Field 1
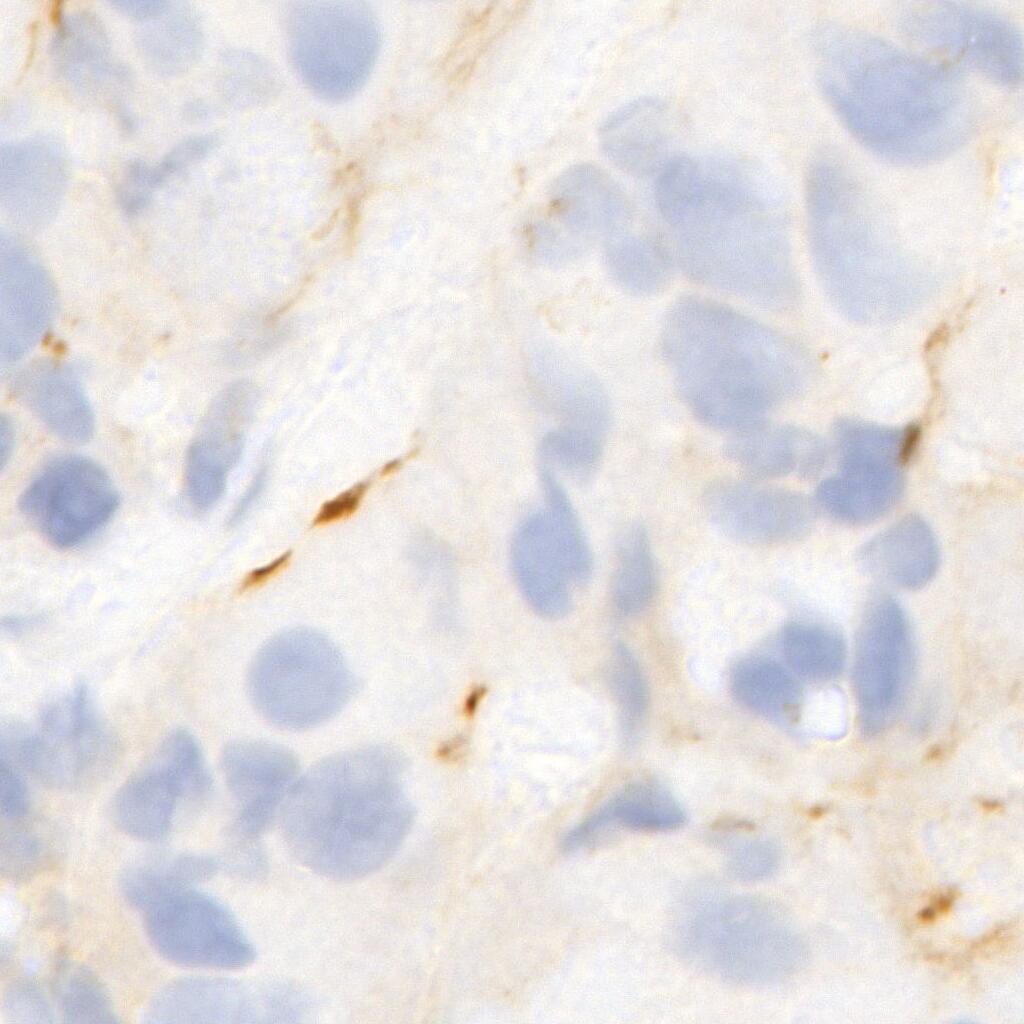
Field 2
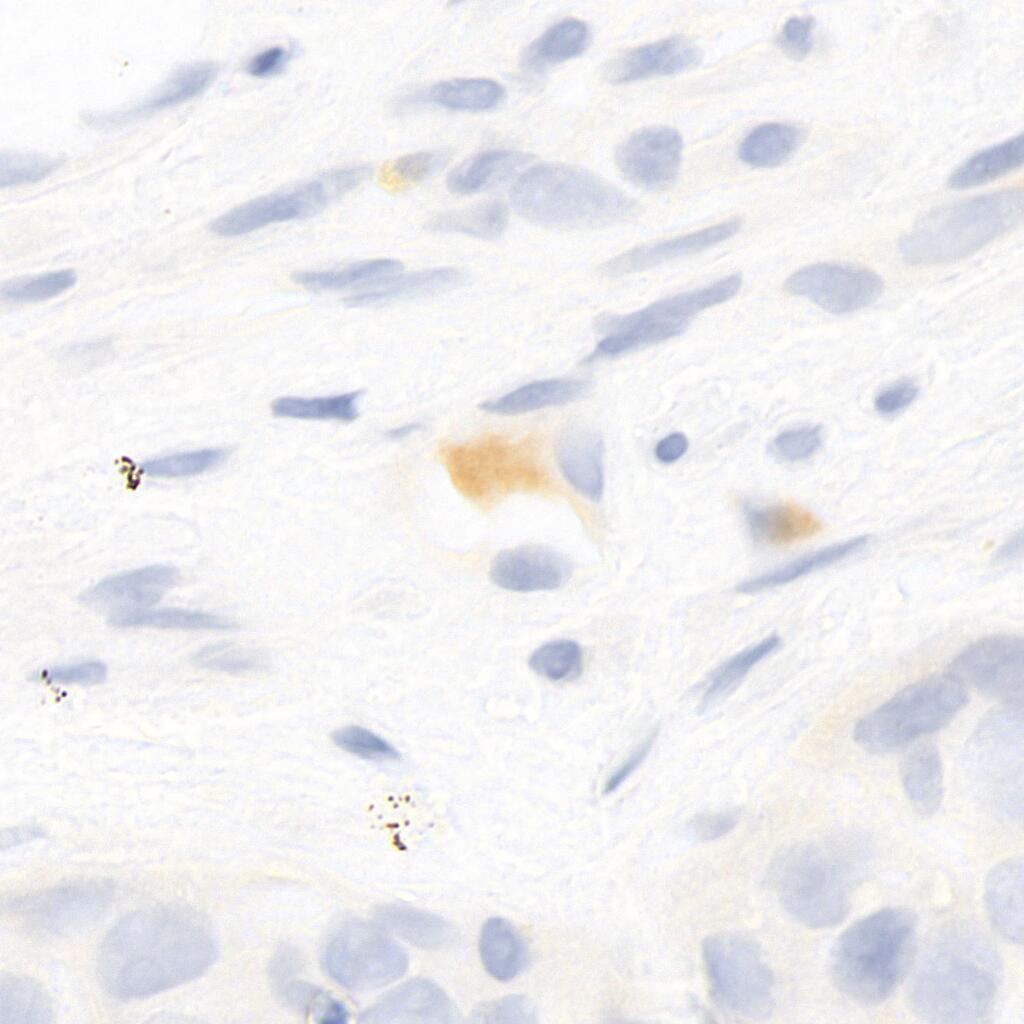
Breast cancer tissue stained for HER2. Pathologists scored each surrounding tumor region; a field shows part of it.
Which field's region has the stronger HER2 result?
The region of Field 1 (1+) scores higher than the region of Field 2 (0).
Field 1: negative.
Field 2: negative.